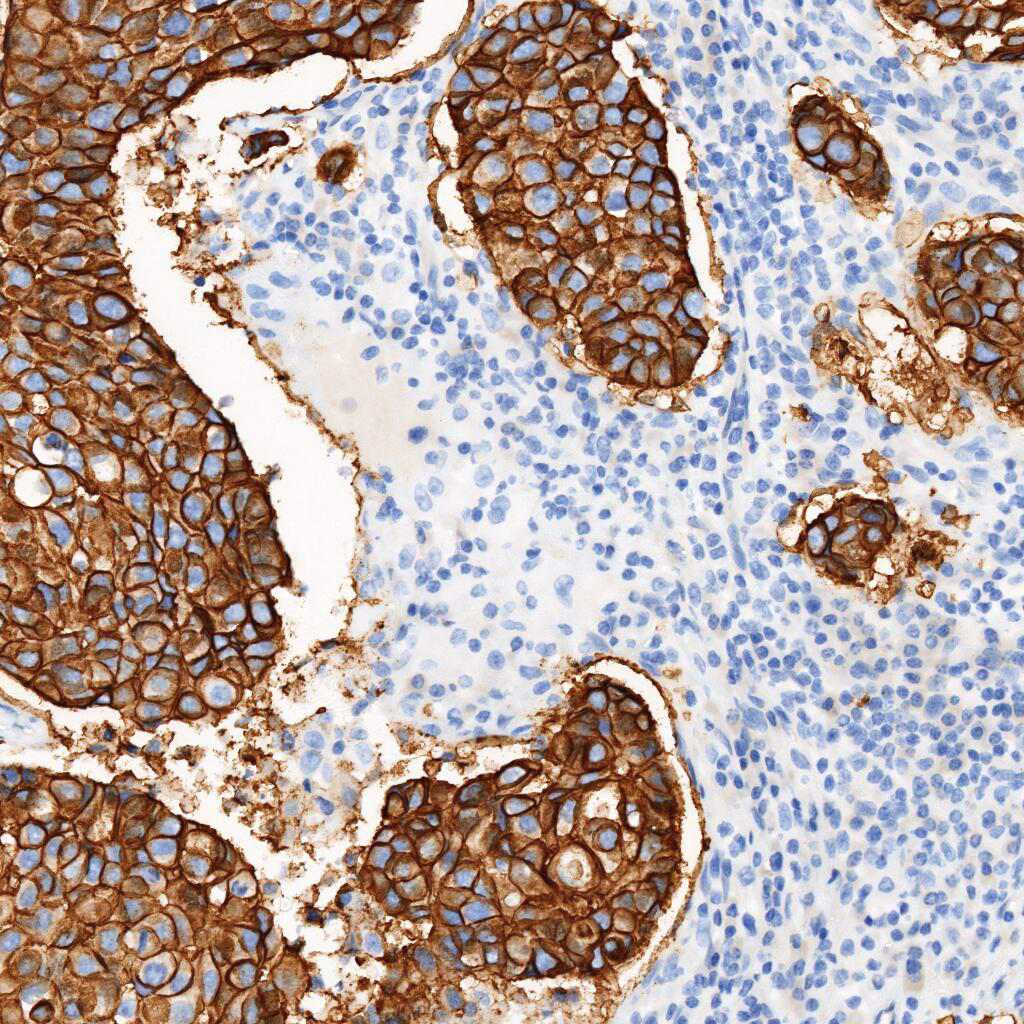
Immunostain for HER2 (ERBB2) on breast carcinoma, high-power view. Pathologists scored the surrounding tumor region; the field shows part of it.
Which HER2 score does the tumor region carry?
Region's HER2 IHC score: 3+, positive. One field does not decide a patient's score, which is read over all tumor cells in the specimen.